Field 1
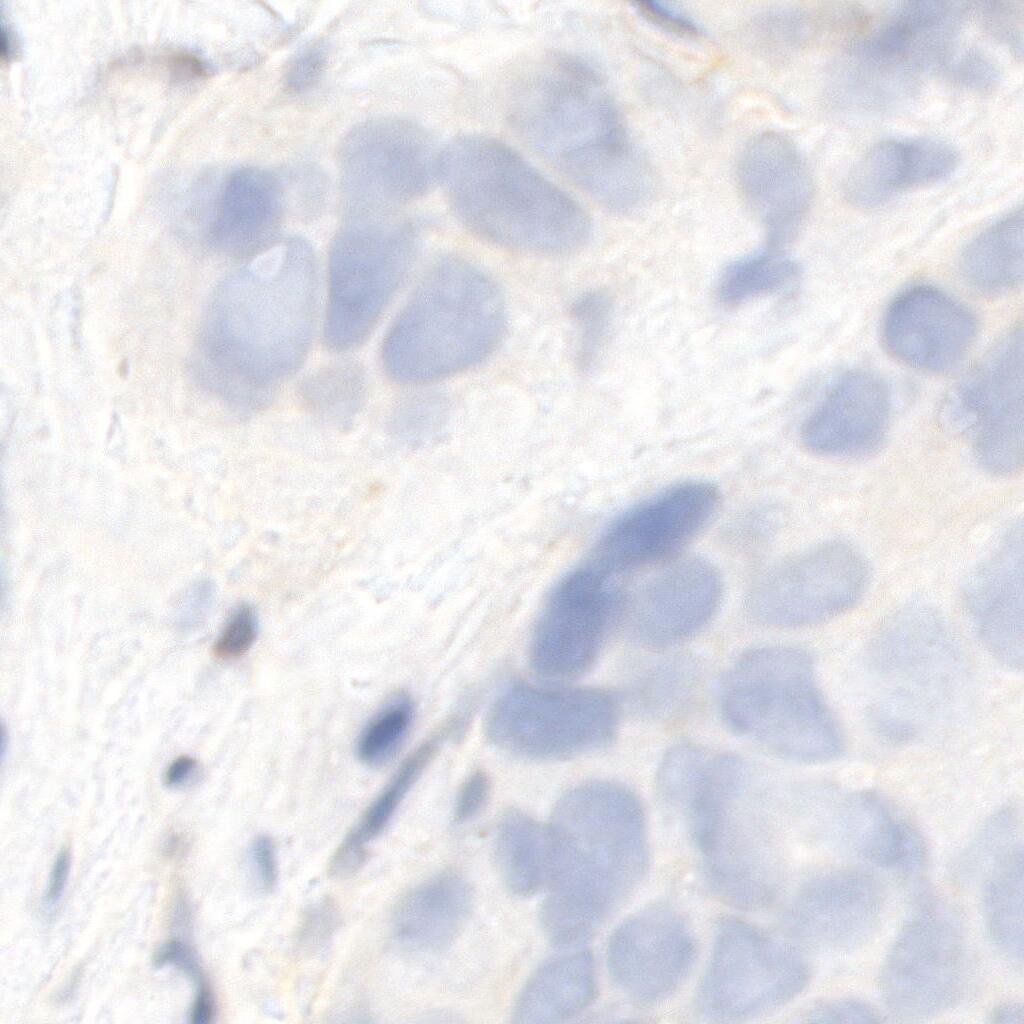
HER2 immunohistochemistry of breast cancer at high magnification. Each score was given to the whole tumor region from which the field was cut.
{"region_her2_score": "0", "interpretation": "negative"}
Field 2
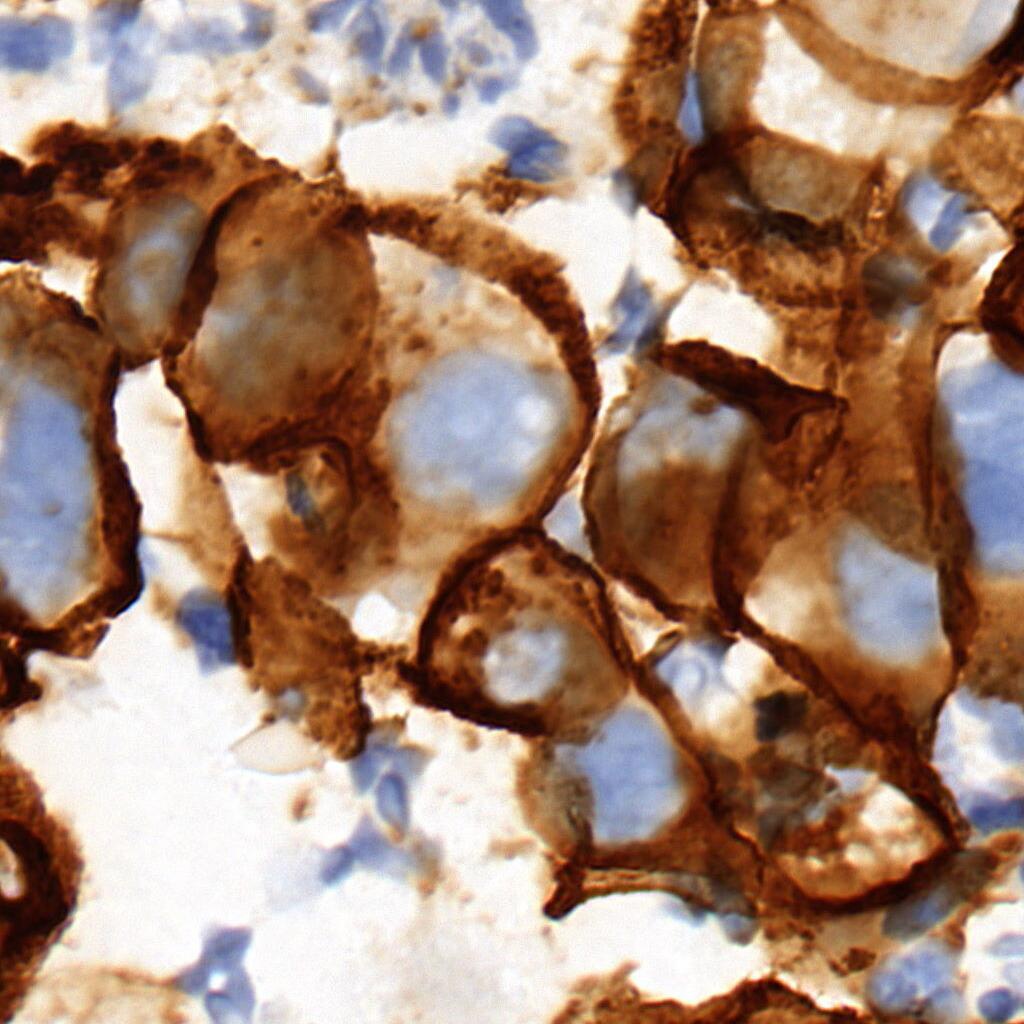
{"region_her2_score": "3+", "interpretation": "positive"}